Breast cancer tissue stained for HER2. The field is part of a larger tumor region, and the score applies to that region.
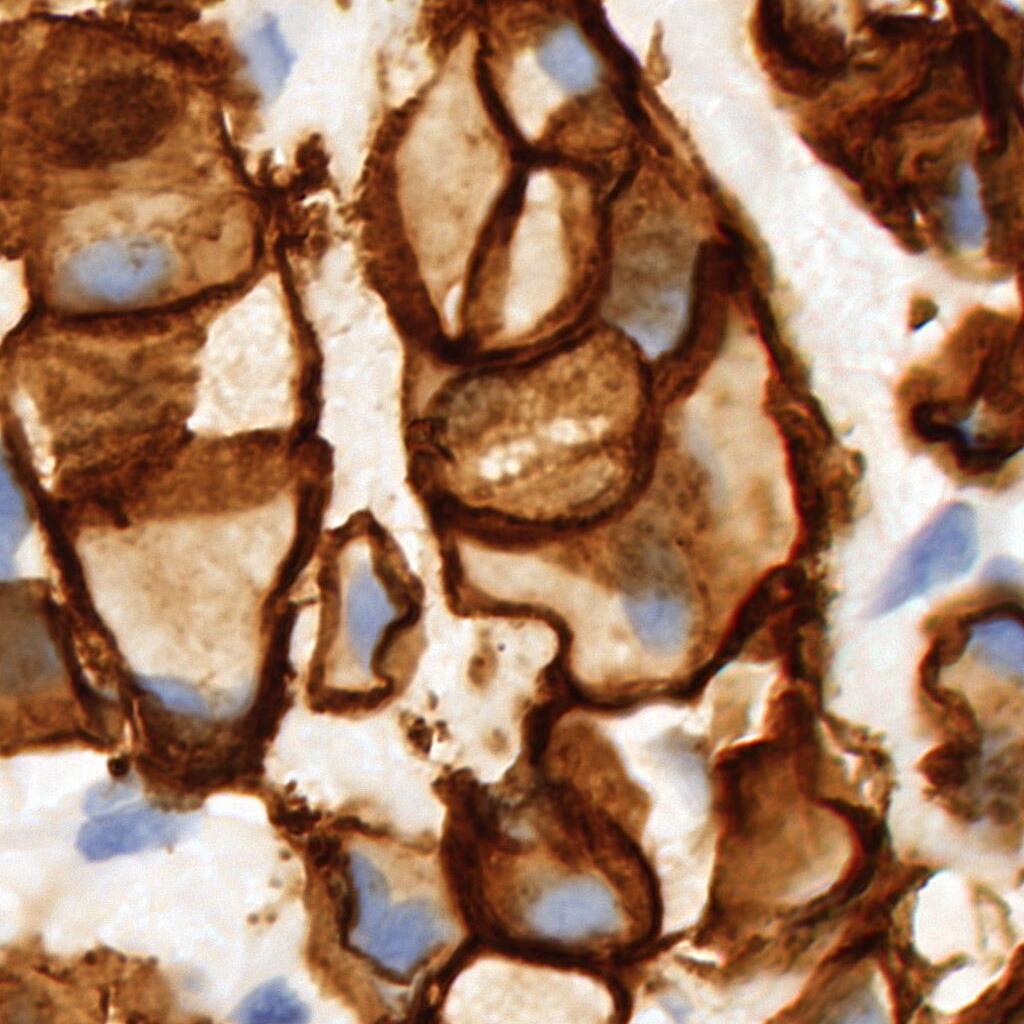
Region's HER2 IHC score: 3+
Interpretation: positive